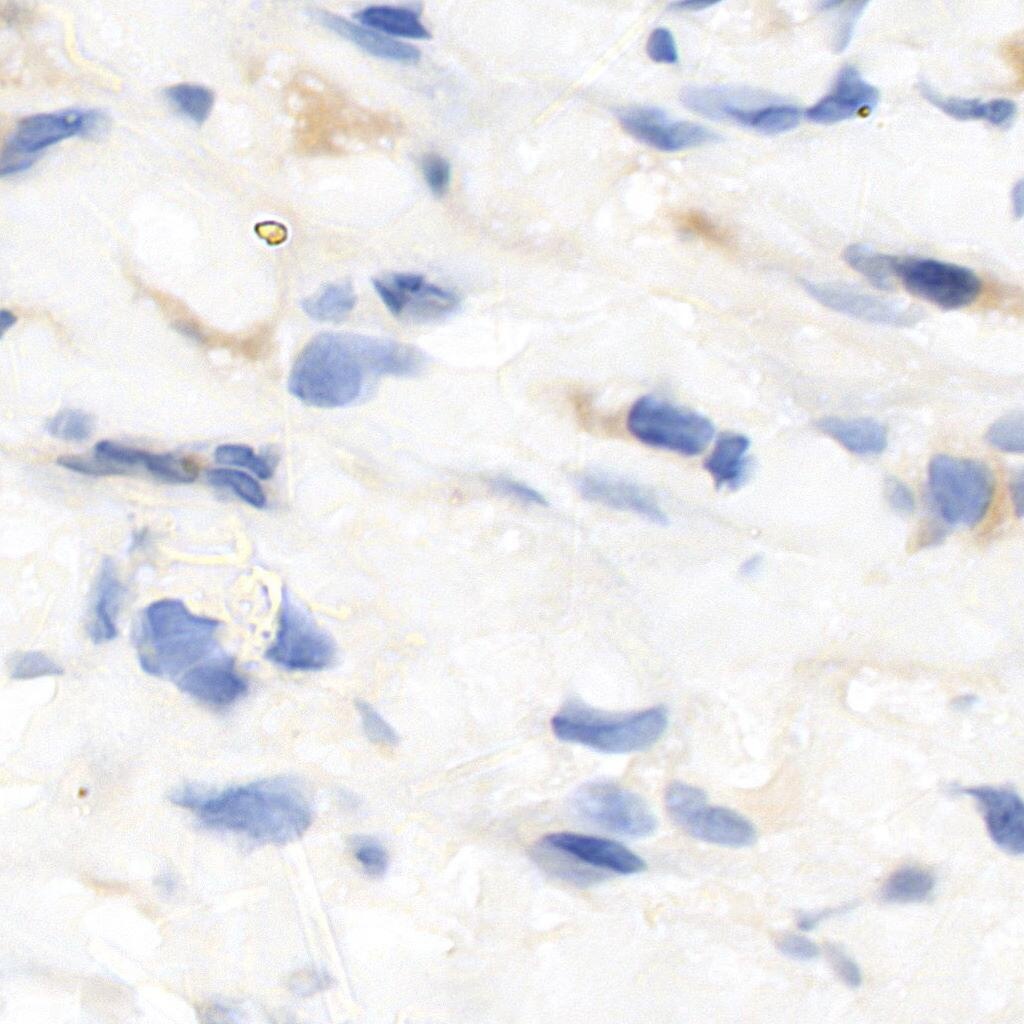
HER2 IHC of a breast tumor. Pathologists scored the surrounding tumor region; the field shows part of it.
The region is negative for HER2 by immunohistochemistry (score 0).